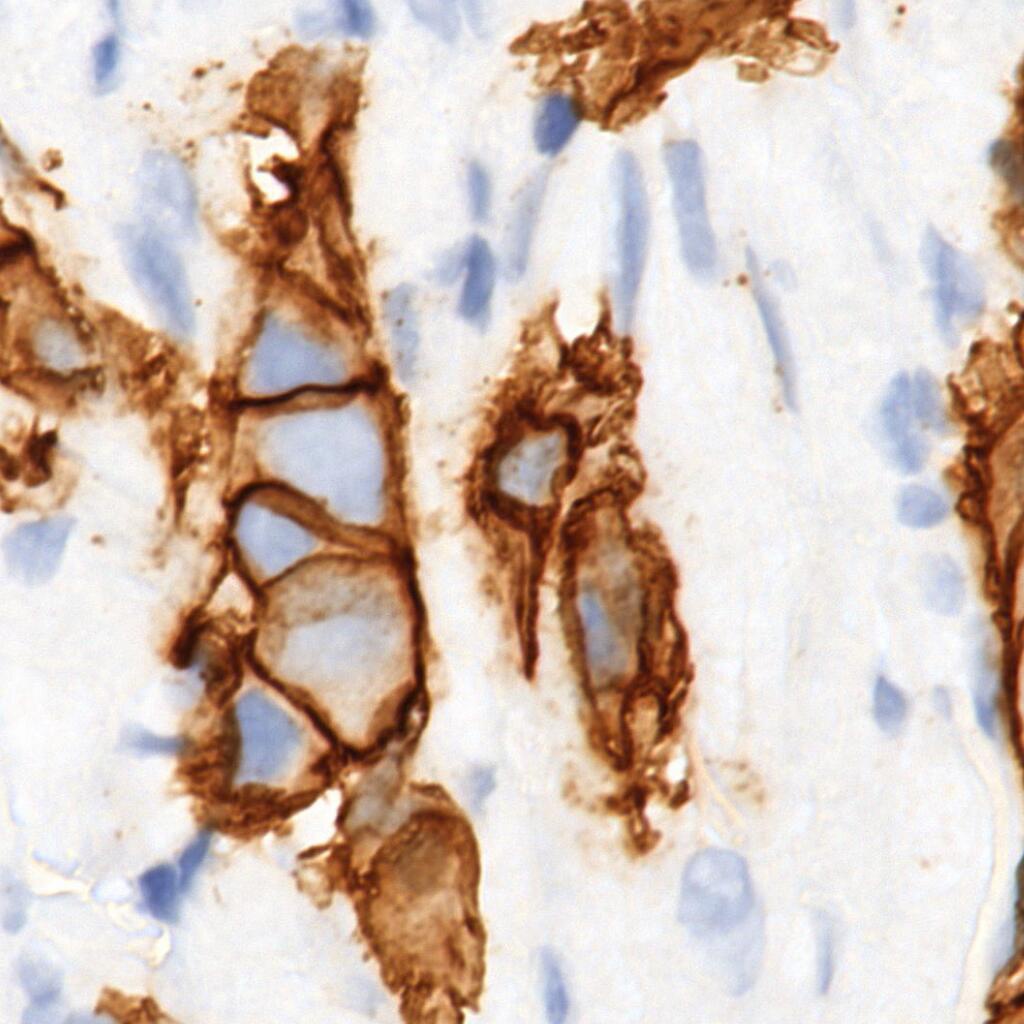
Immunostain for HER2 (ERBB2) on breast carcinoma, high-power view.
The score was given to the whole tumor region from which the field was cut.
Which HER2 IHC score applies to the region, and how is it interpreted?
IHC score of the tumor region: 3+, positive.